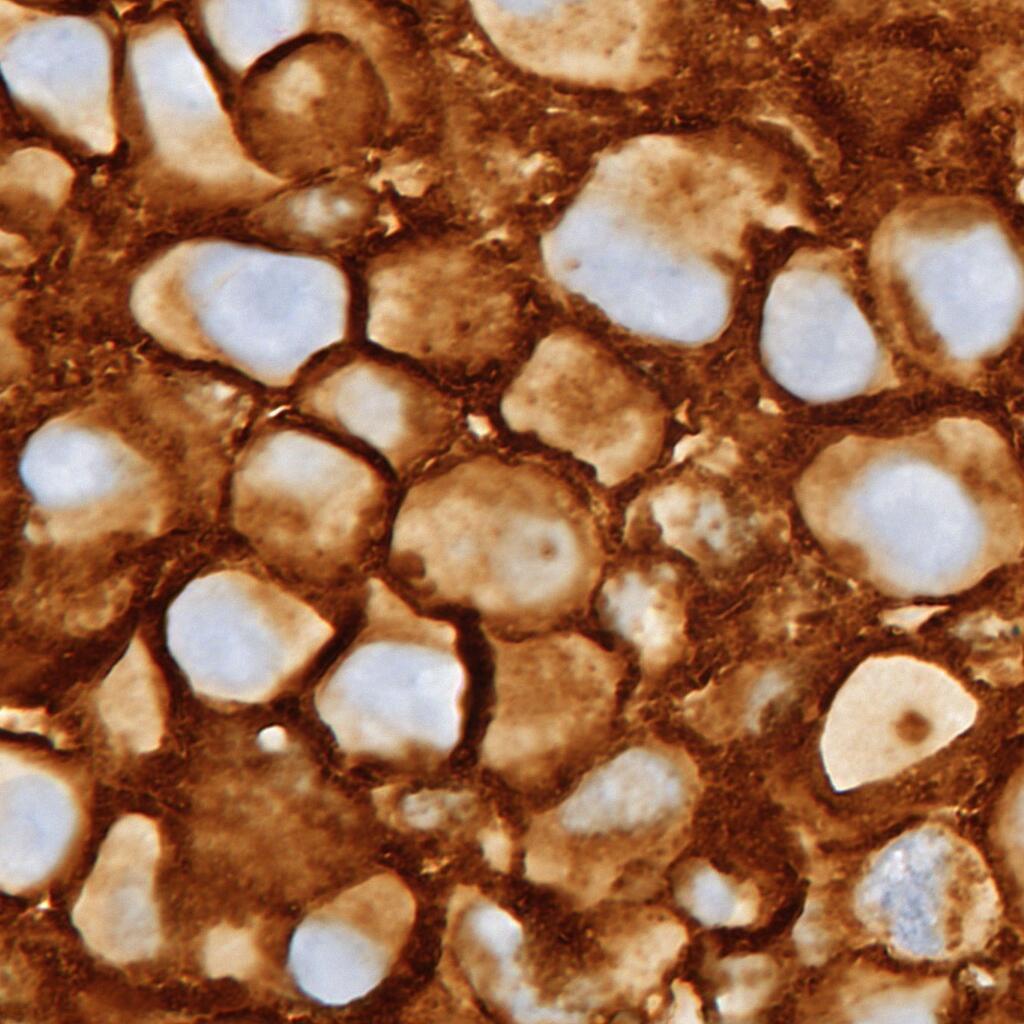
HER2 IHC of a breast tumor.
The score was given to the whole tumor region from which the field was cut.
Region's HER2 IHC score: 3+, positive. This score means intense, complete circumferential membrane staining in over 10% of tumor cells.